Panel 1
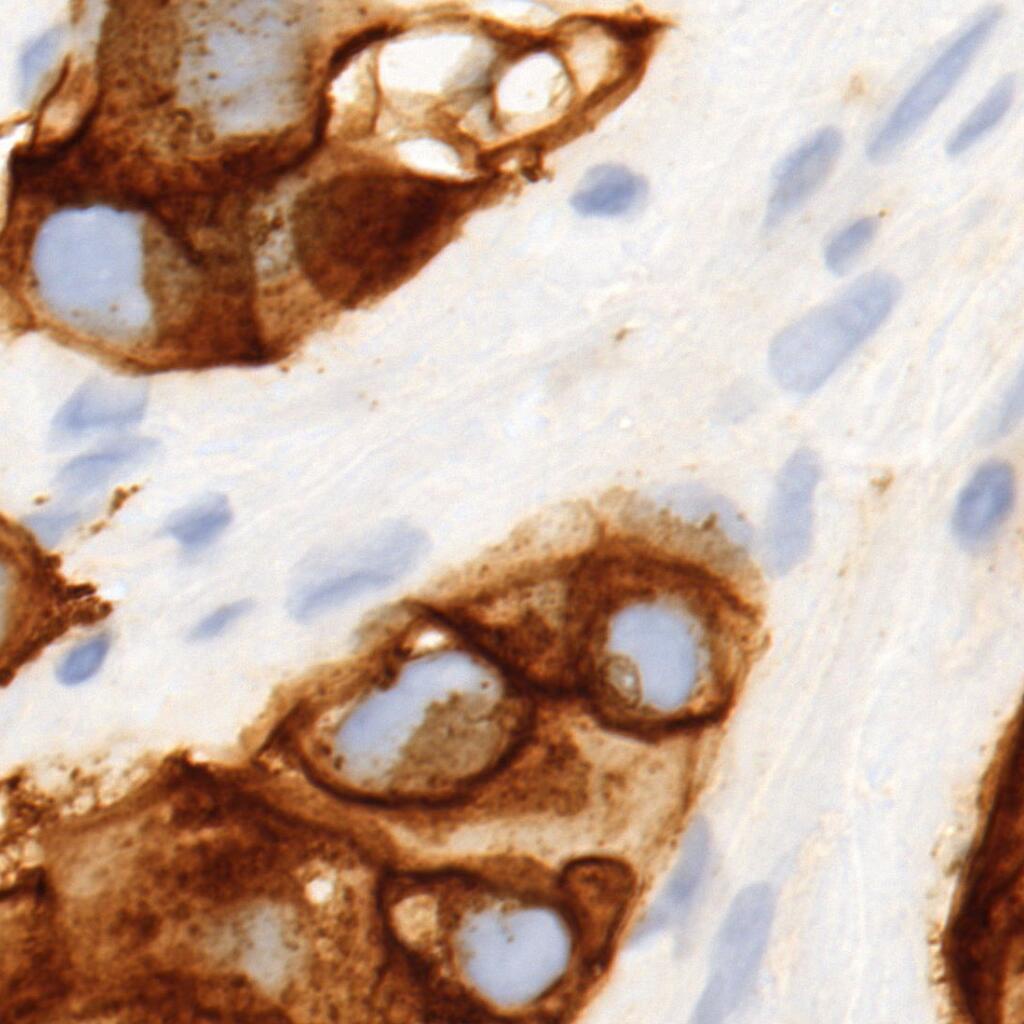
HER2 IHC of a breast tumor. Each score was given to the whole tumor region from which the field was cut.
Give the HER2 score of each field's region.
IHC score of the tumor region: 3+ (positive).
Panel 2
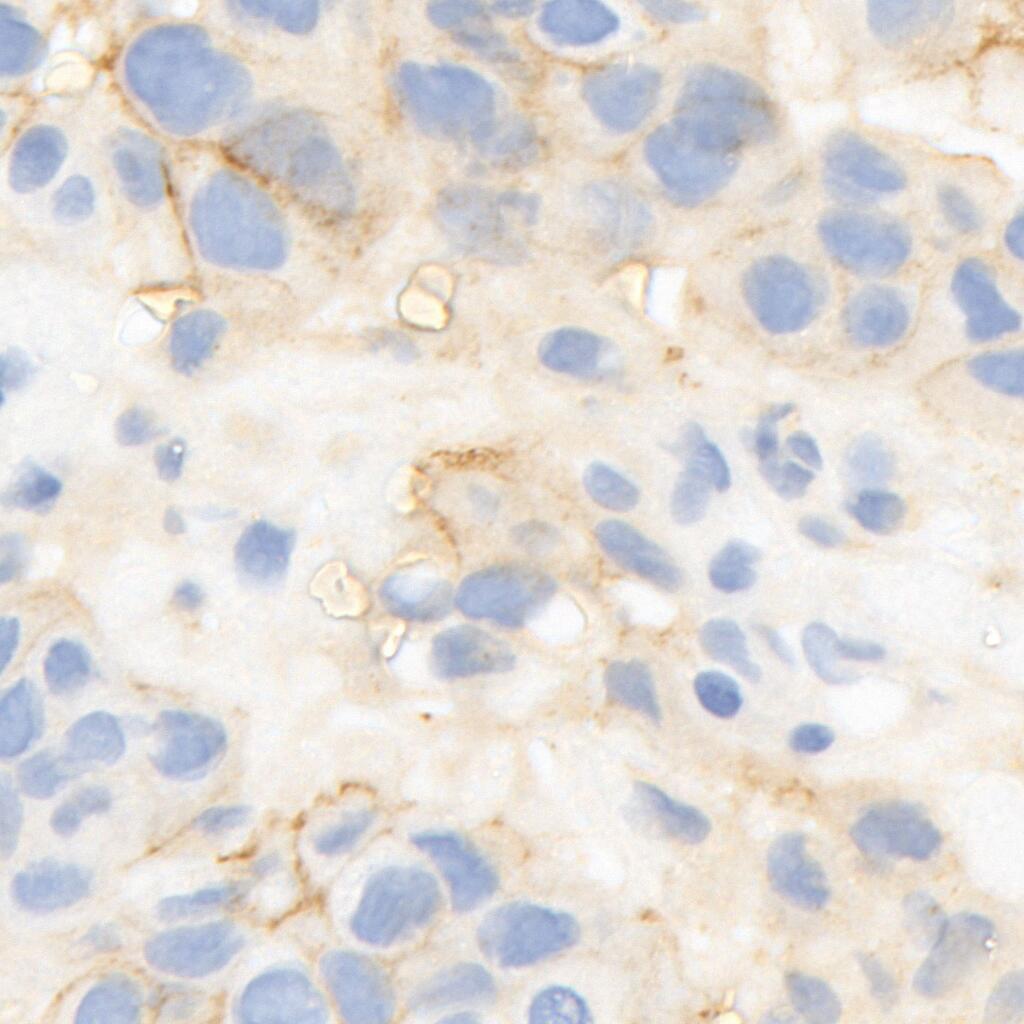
Region's HER2 IHC score: 1+, negative.
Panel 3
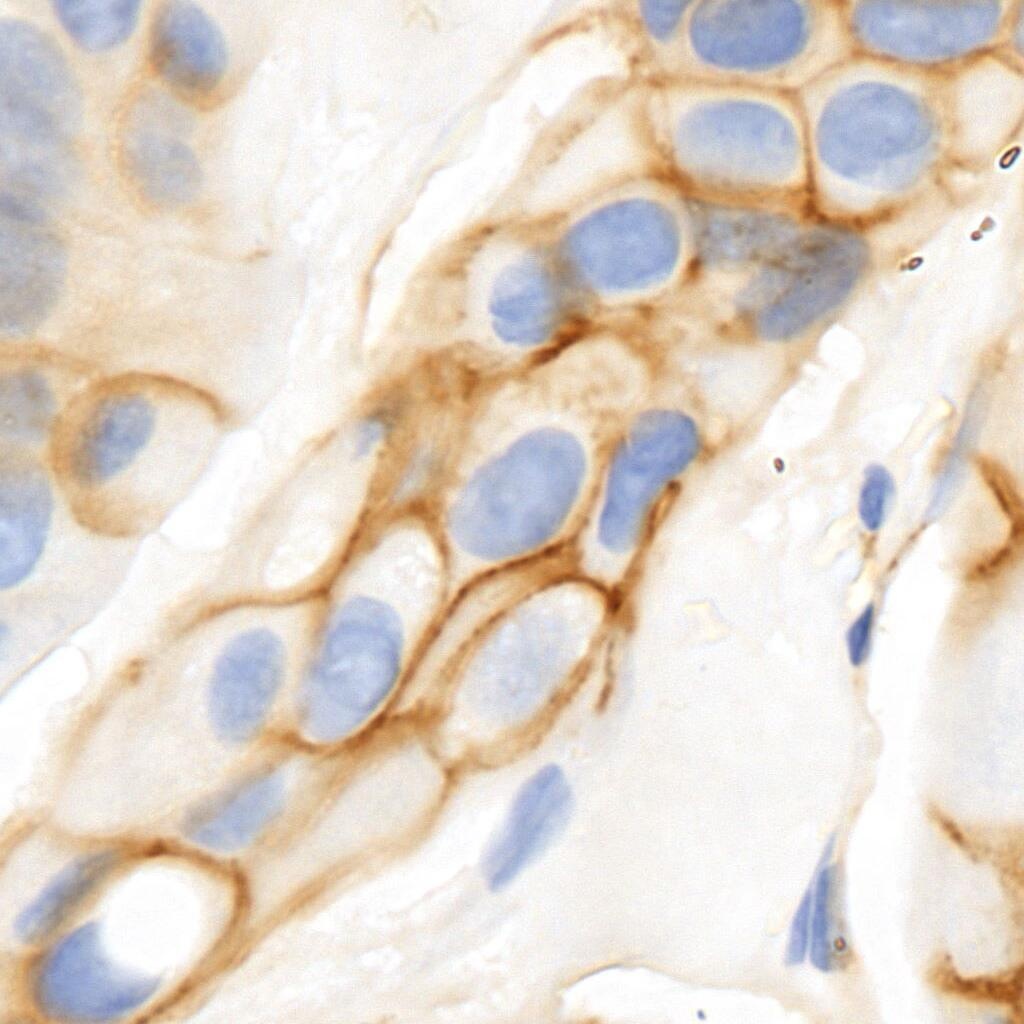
HER2 score of the region: 2+ (equivocal).